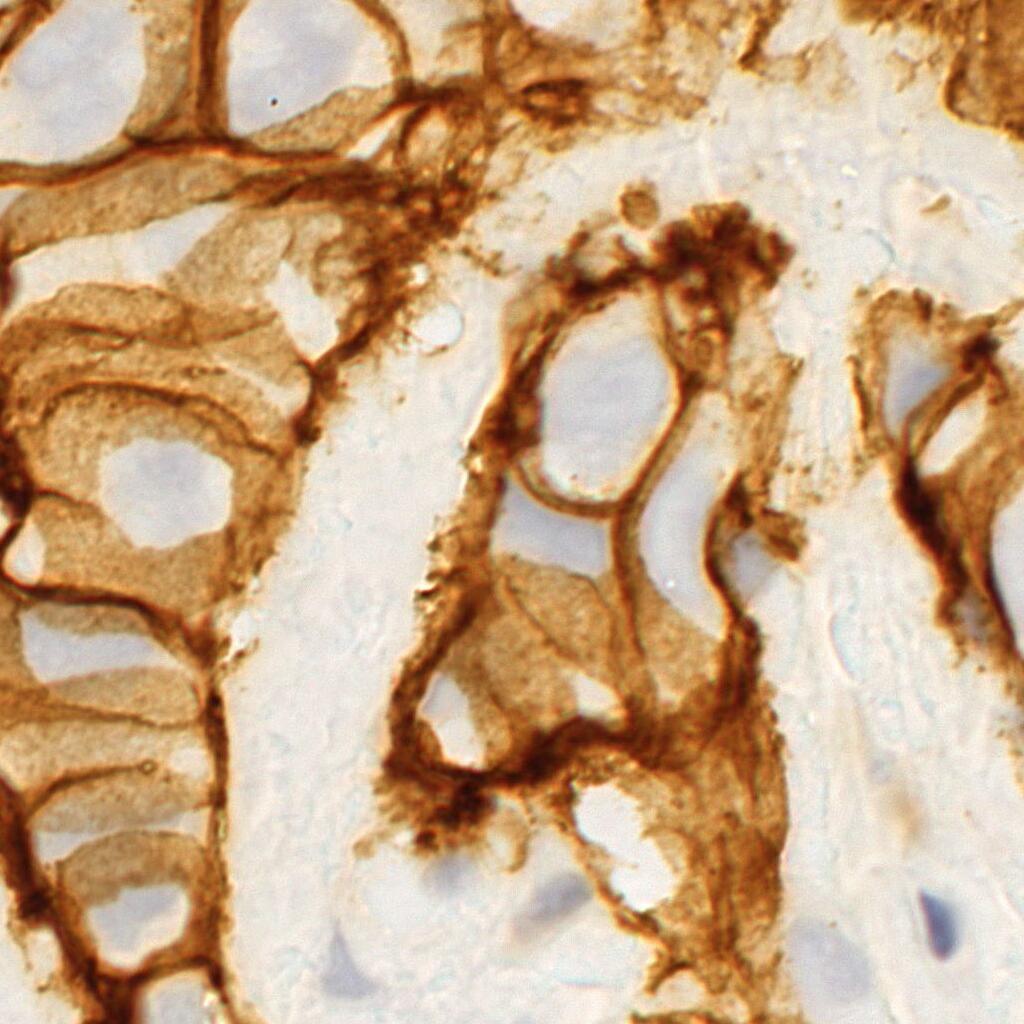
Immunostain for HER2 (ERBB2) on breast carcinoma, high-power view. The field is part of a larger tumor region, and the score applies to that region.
Region's HER2 IHC score: 3+
Interpretation: positive